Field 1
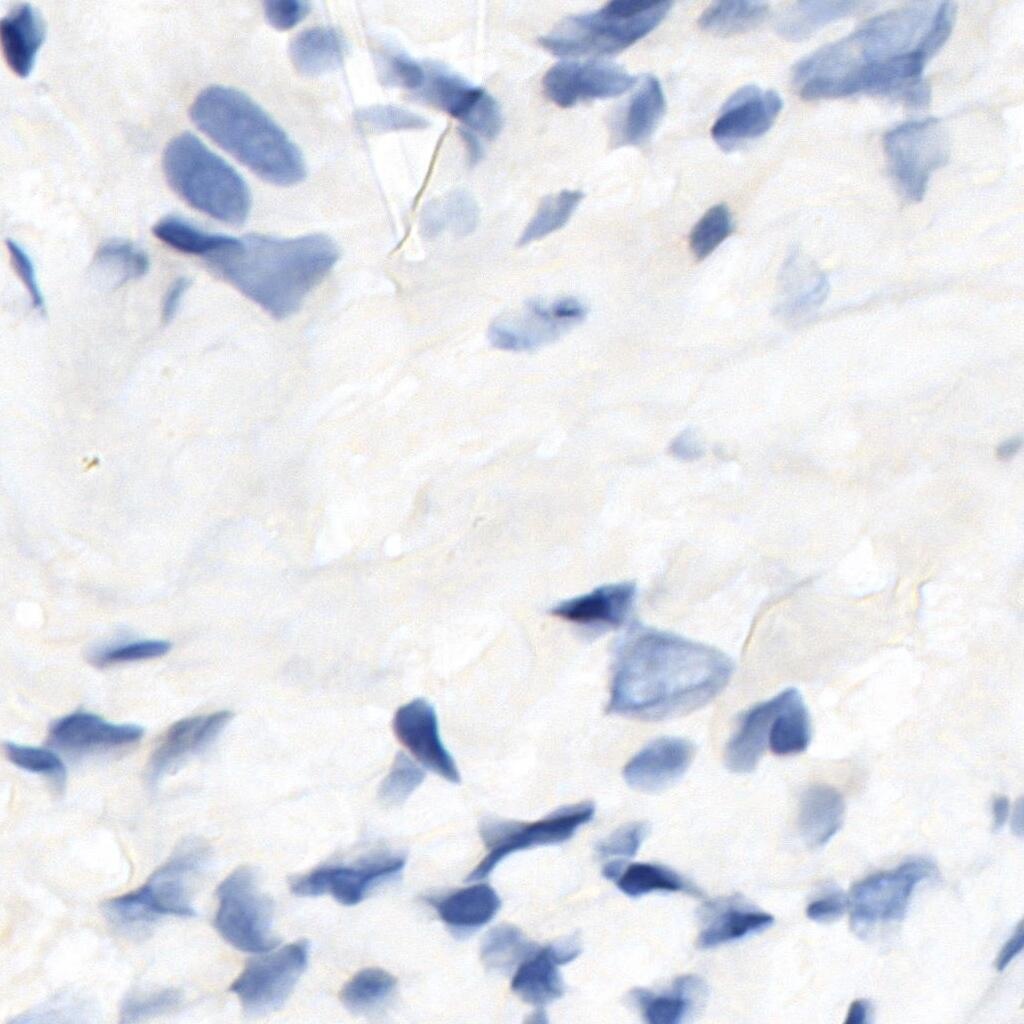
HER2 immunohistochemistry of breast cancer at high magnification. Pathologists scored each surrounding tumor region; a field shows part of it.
HER2 score of the region: 0
Interpretation: negative
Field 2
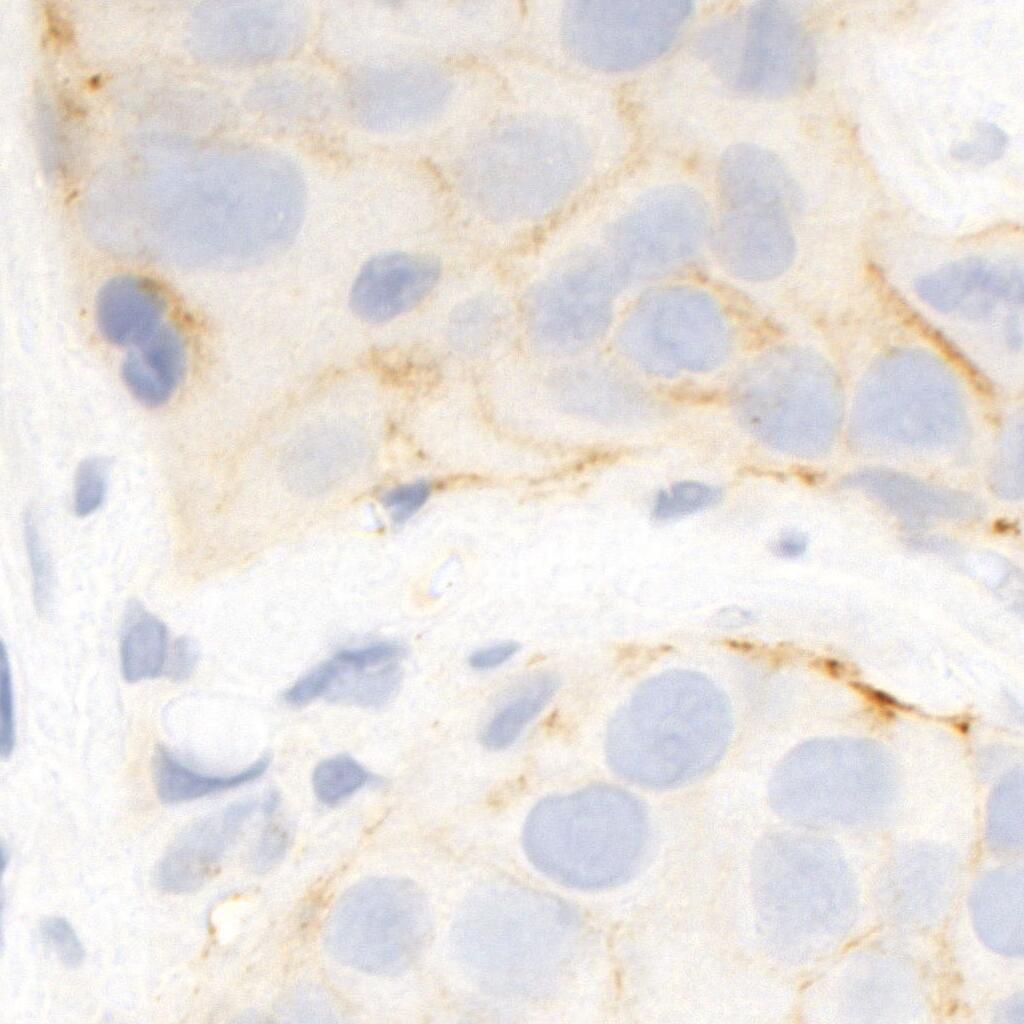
IHC score of the tumor region: 1+
Interpretation: negative
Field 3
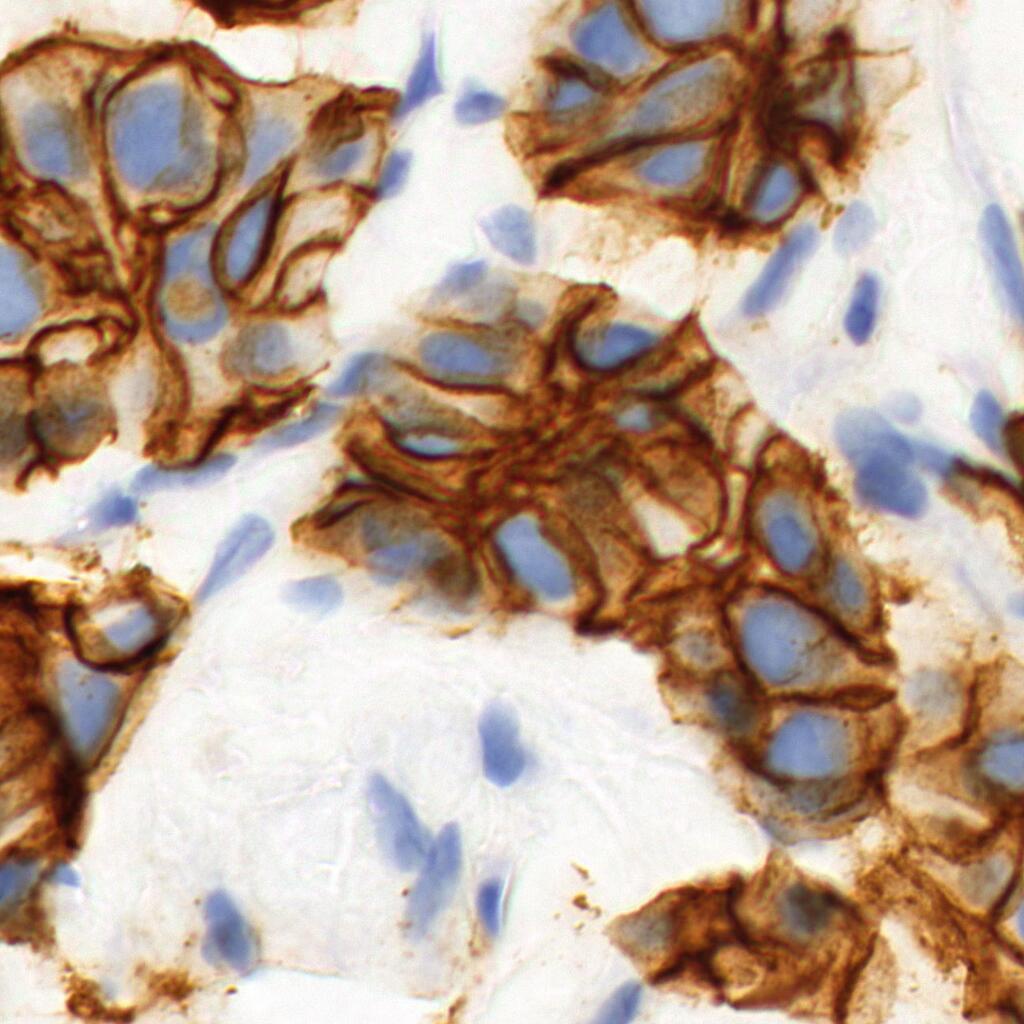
IHC score of the tumor region: 3+
Interpretation: positive